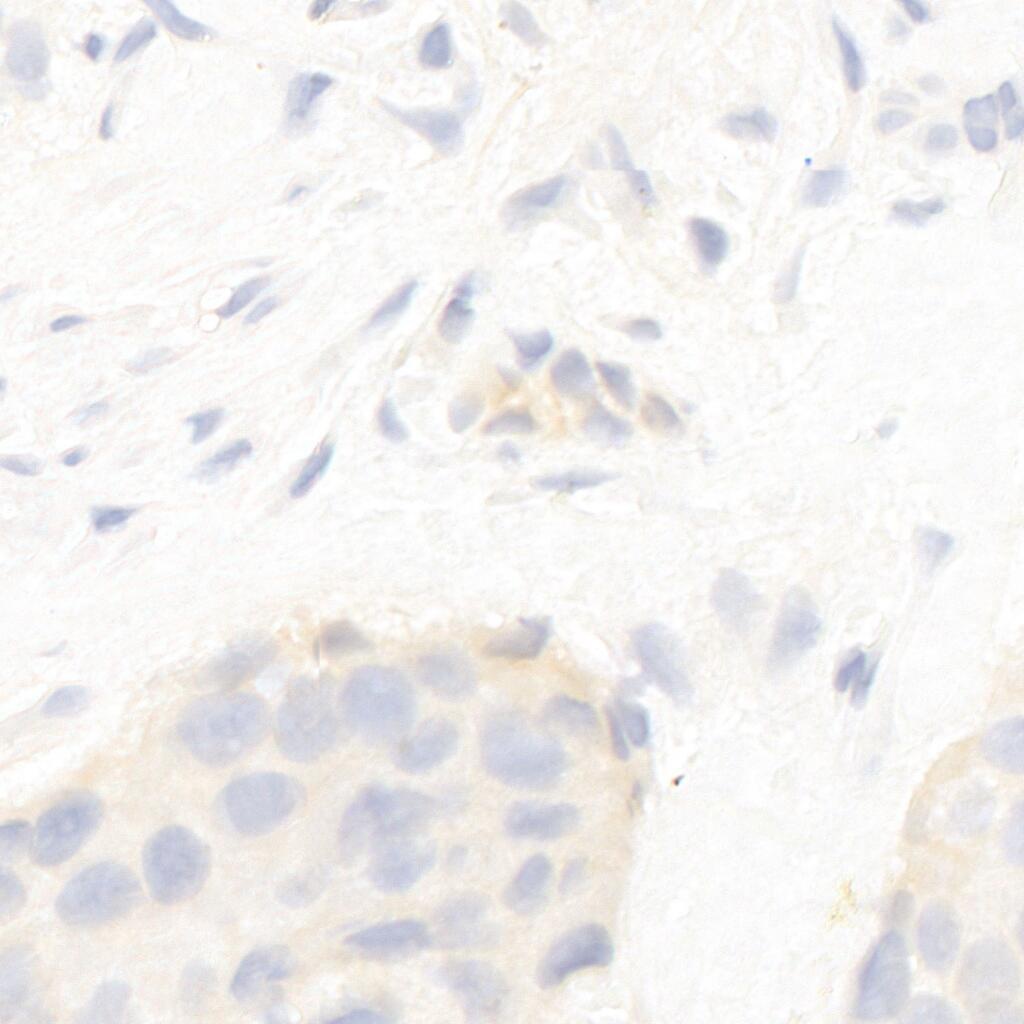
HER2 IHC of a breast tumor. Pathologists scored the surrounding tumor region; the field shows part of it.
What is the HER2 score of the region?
HER2 score of the region: 0 (negative).